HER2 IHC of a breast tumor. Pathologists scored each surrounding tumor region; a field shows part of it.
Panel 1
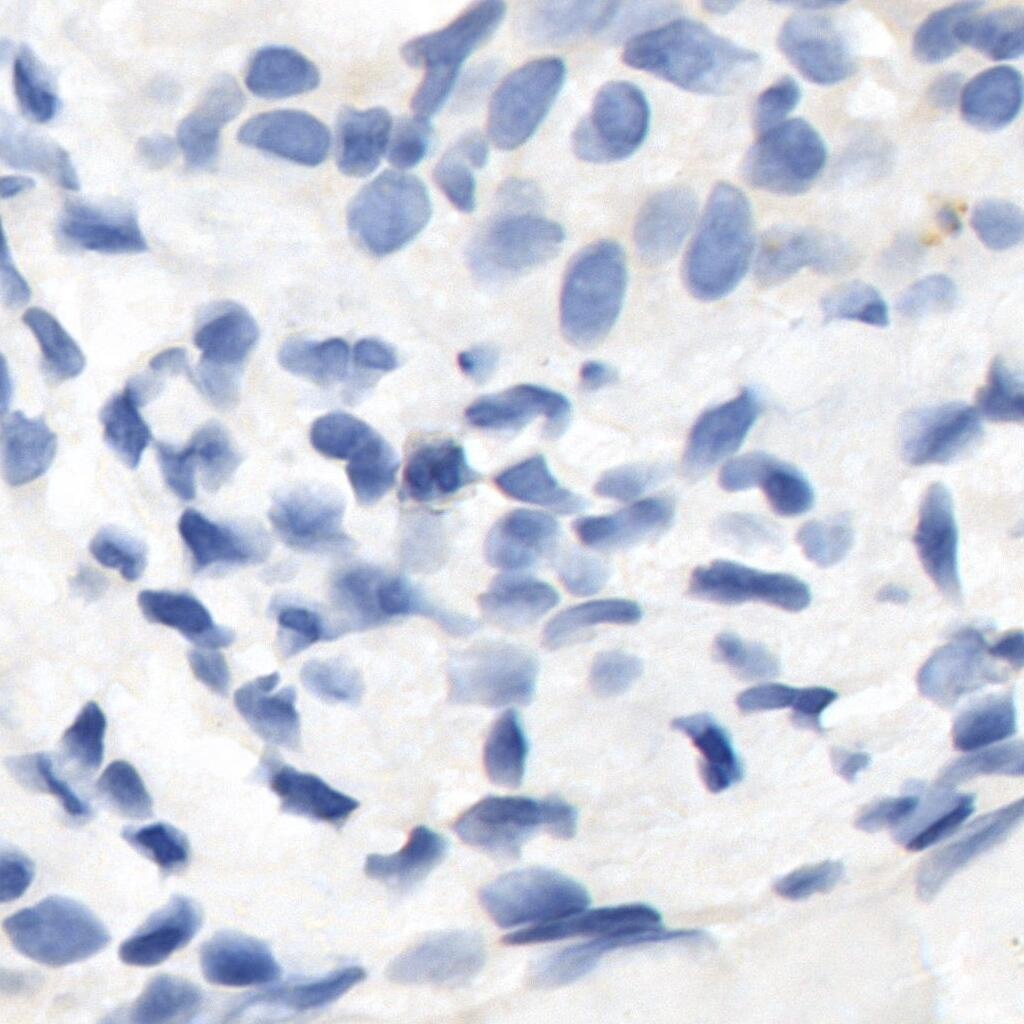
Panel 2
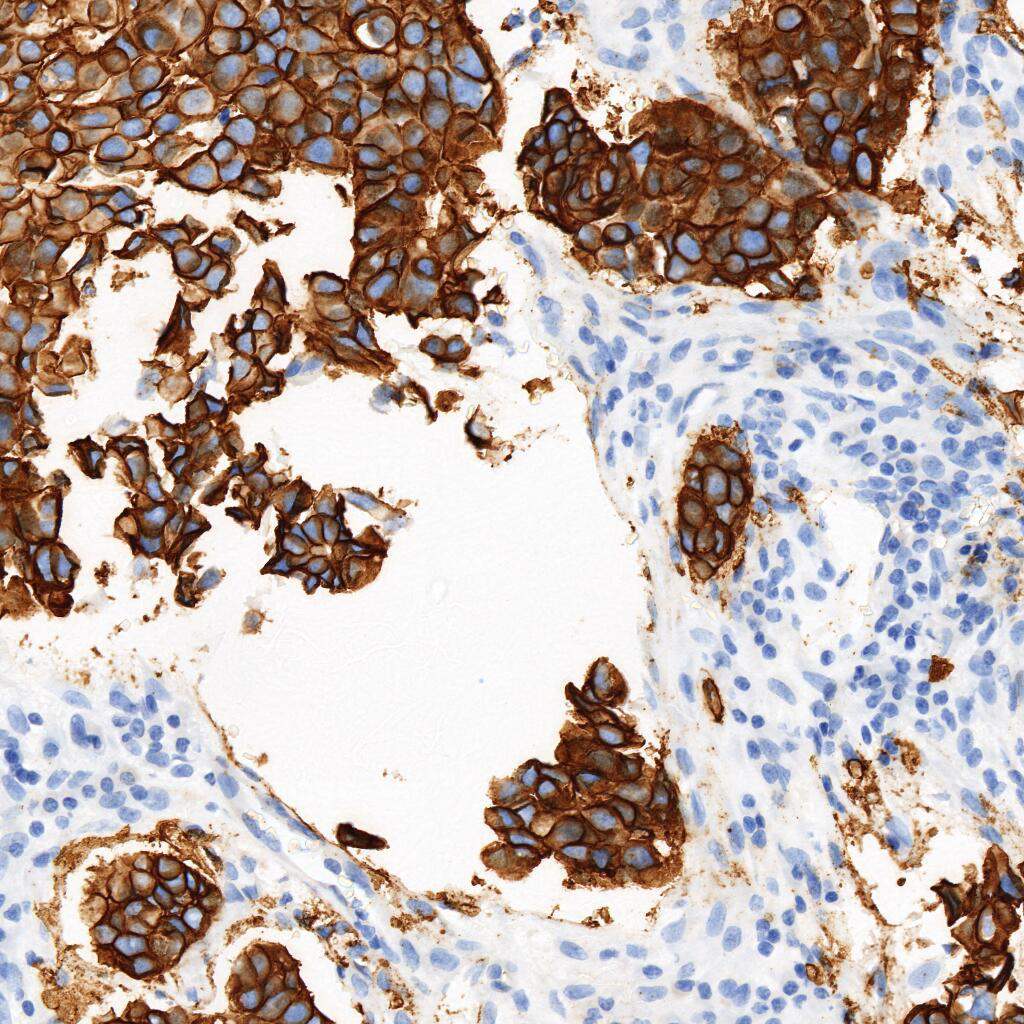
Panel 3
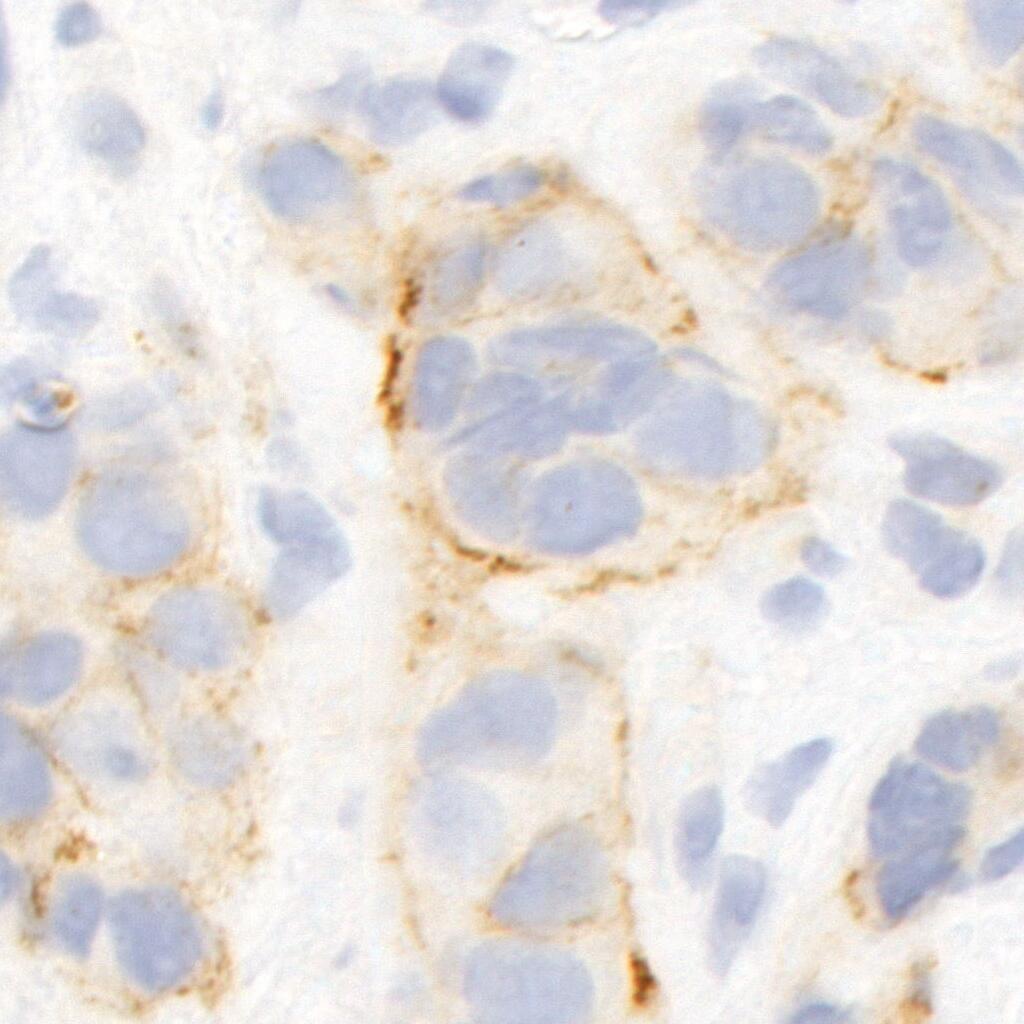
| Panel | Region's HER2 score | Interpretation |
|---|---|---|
| 1 | 0 | negative |
| 2 | 3+ | positive |
| 3 | 1+ | negative |